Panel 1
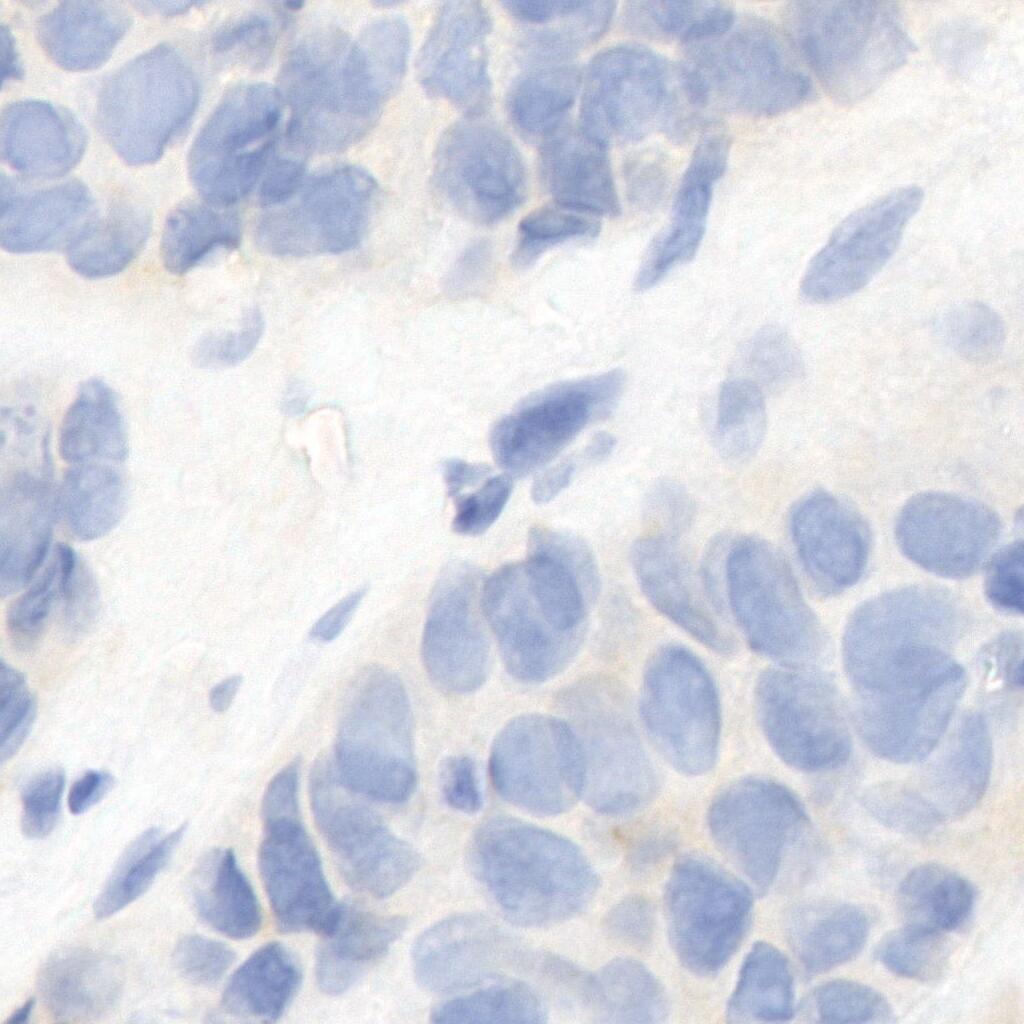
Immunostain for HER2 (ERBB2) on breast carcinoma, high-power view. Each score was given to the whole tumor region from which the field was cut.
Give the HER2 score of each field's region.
The region is negative for HER2 by immunohistochemistry (score 0).
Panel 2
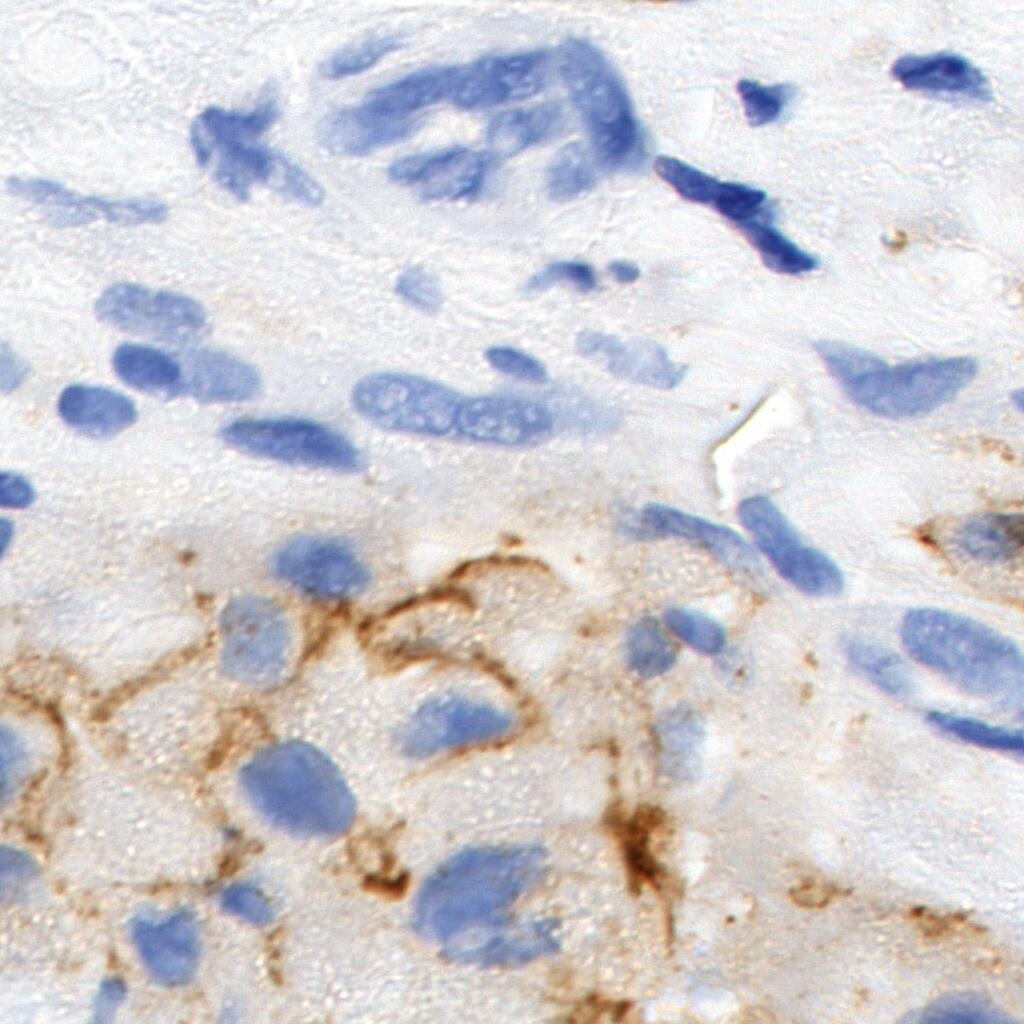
The region is equivocal for HER2 by immunohistochemistry (score 2+).
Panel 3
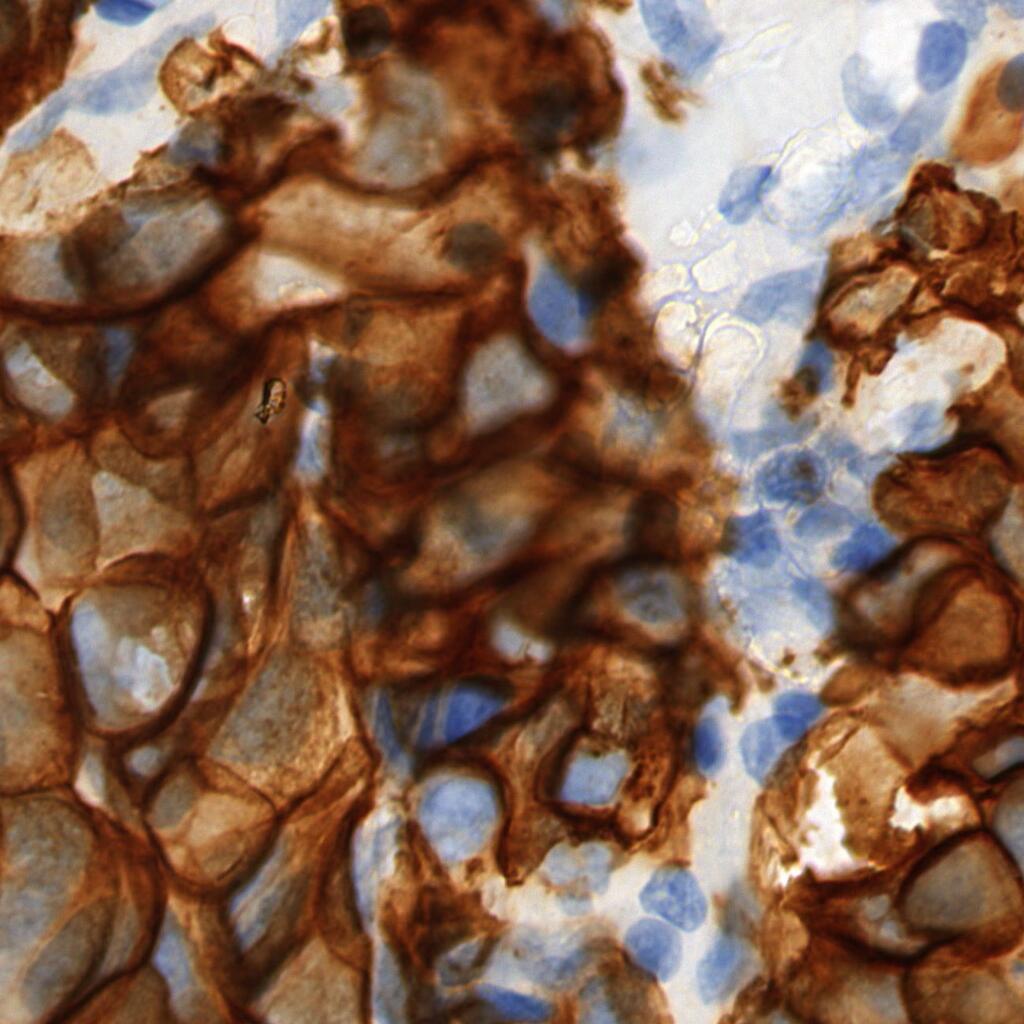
IHC score of the tumor region: 3+, positive.